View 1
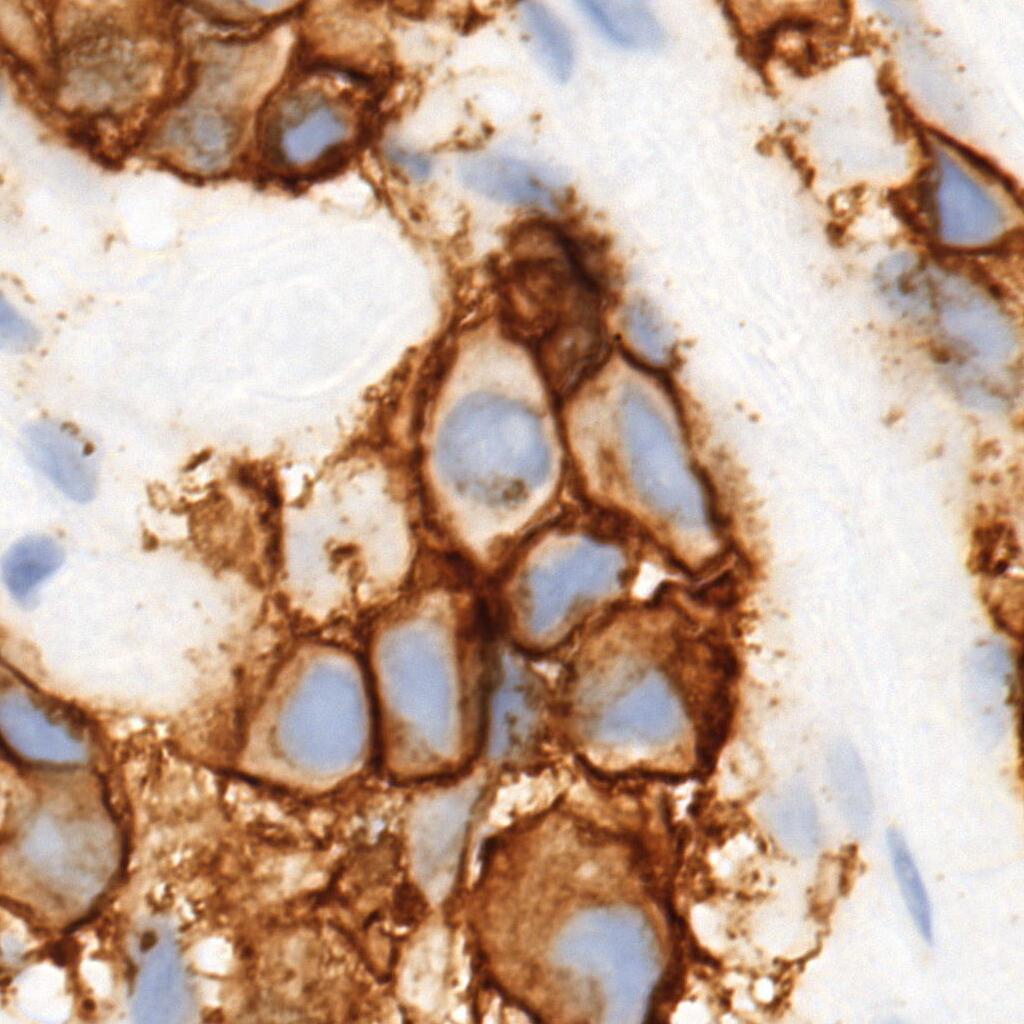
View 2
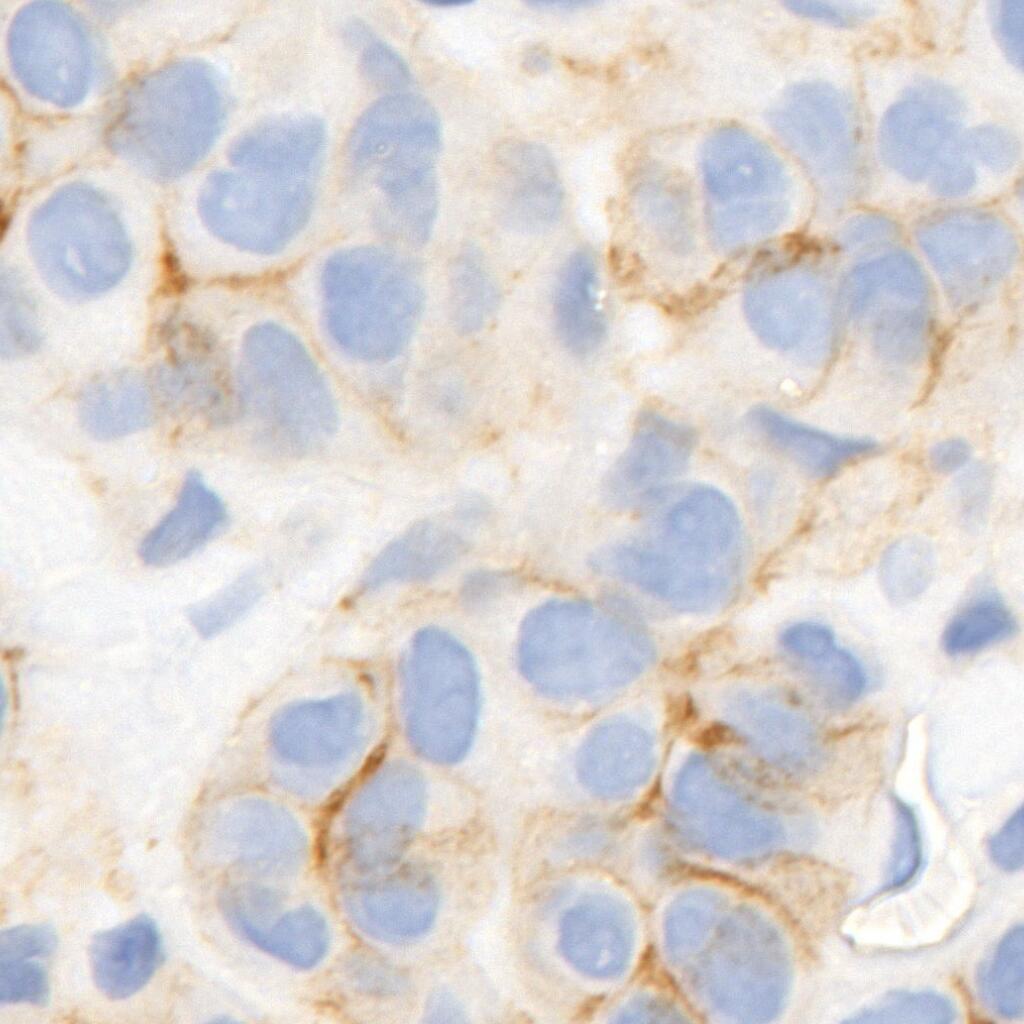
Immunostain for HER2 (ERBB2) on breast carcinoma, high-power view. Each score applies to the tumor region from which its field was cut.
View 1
The region scores 3+, which is positive.
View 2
IHC score of the tumor region: 1+ (negative).